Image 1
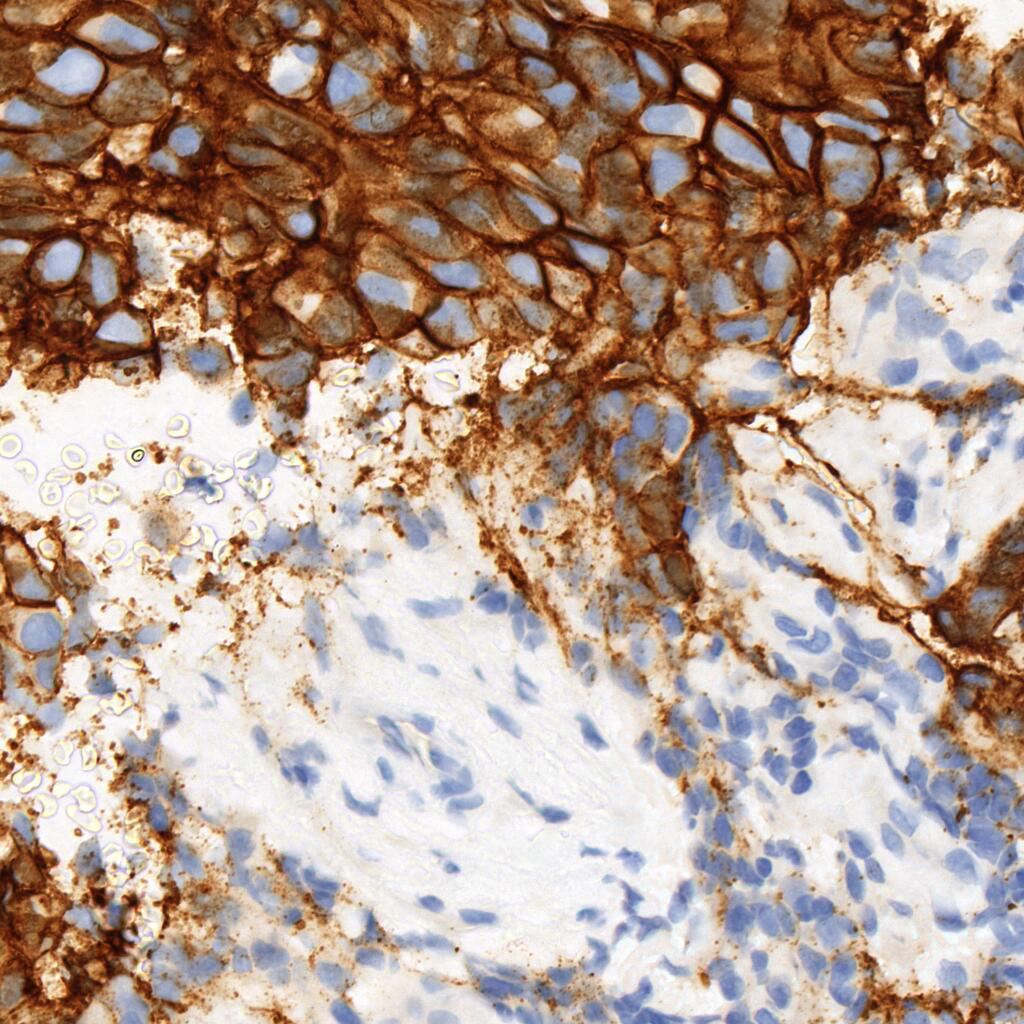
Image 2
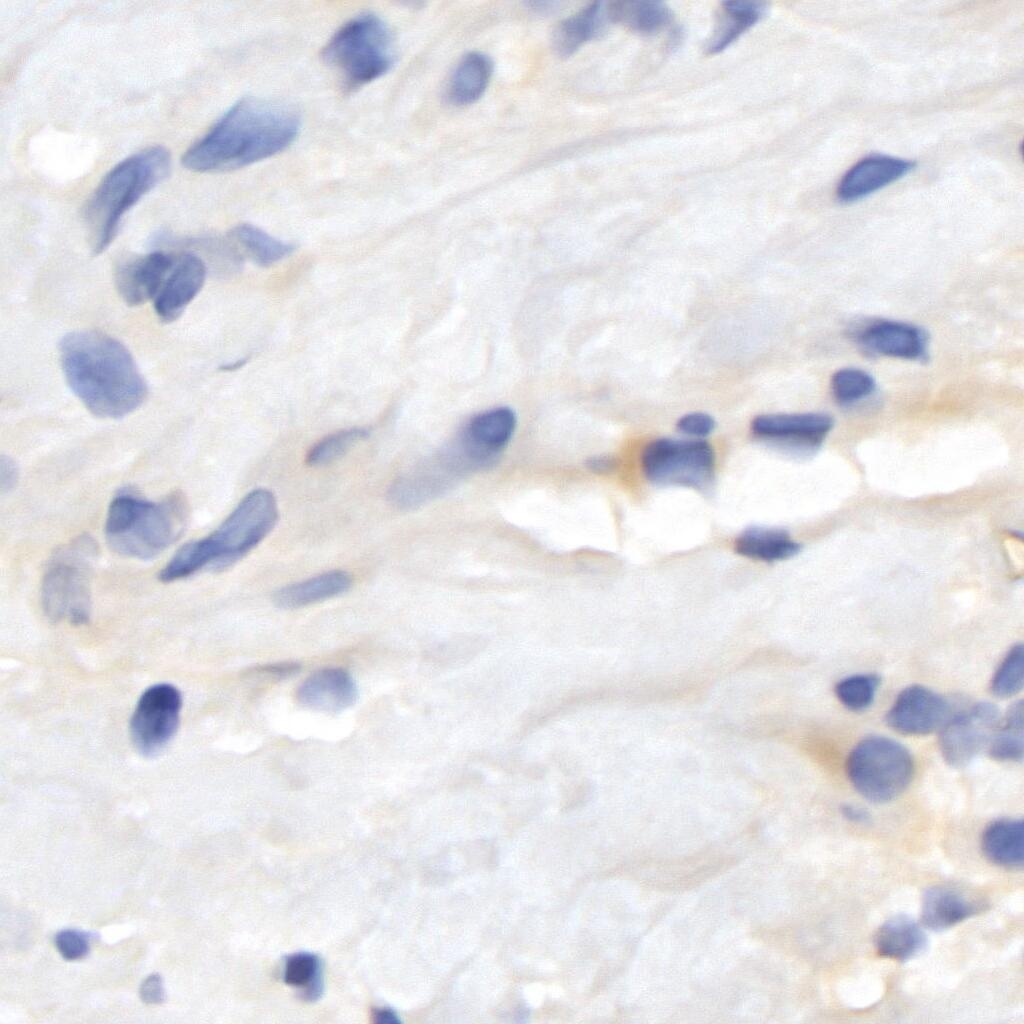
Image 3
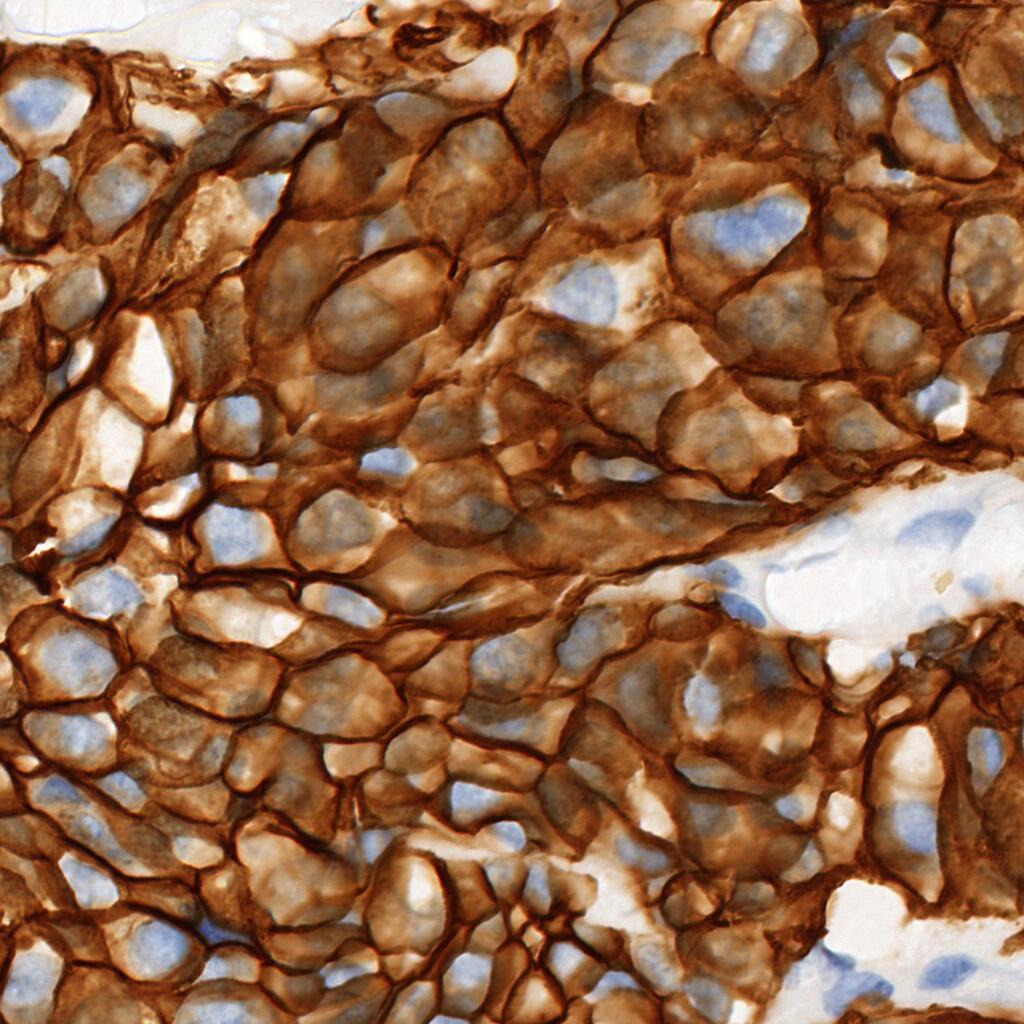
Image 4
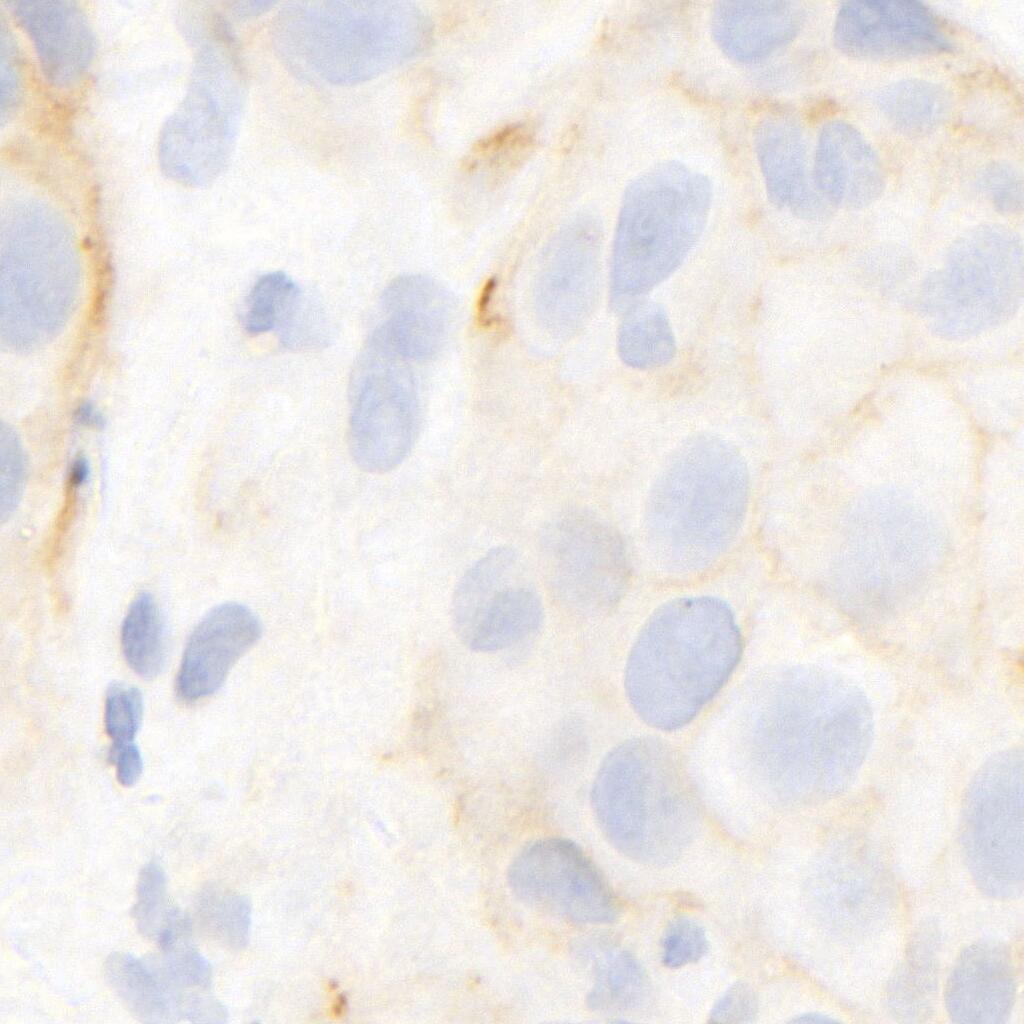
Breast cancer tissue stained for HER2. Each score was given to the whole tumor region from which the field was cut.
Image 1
The region is positive for HER2 by immunohistochemistry (score 3+). One field does not decide a patient's score, which is read over all tumor cells in the specimen.
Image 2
The region scores 0, which is negative.
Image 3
HER2 score of the region: 3+, positive.
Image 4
The region scores 1+, a score defined as faint or weak, incomplete membrane staining. The result is negative.